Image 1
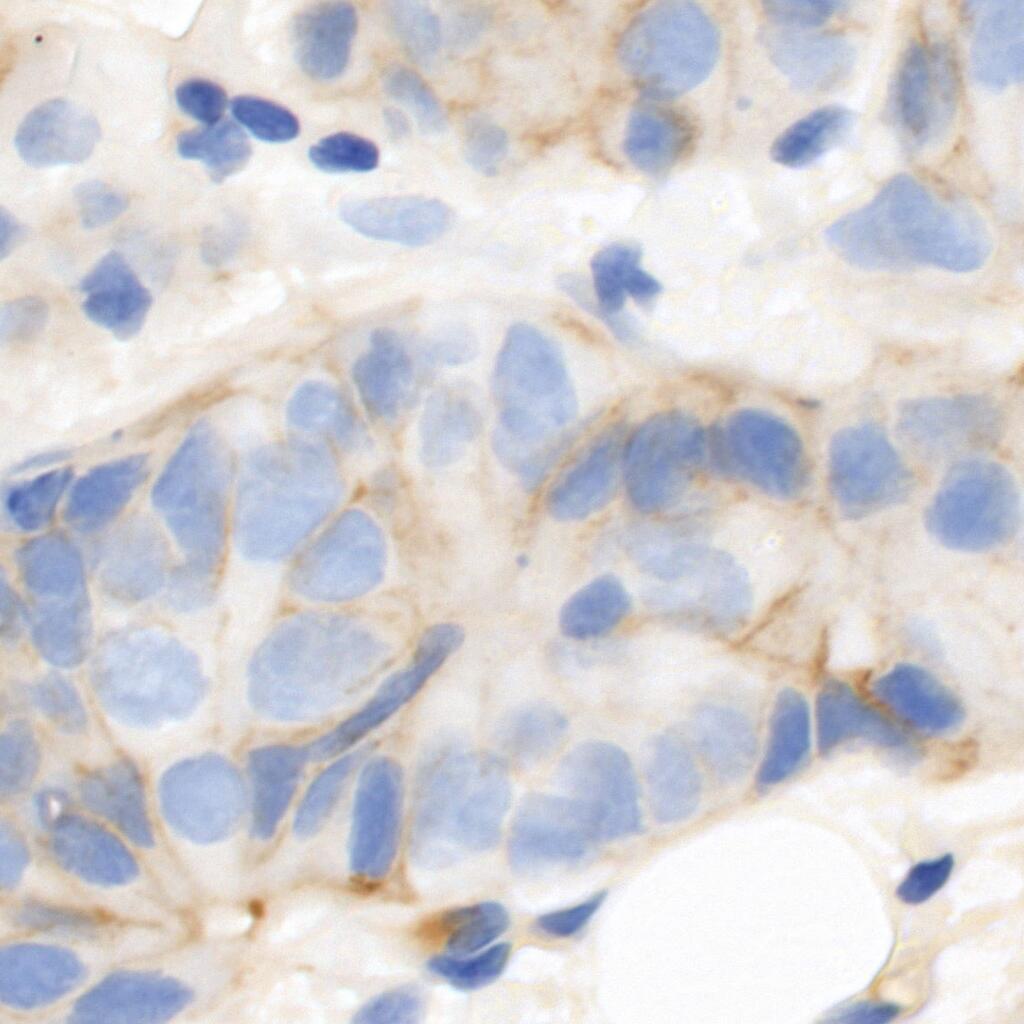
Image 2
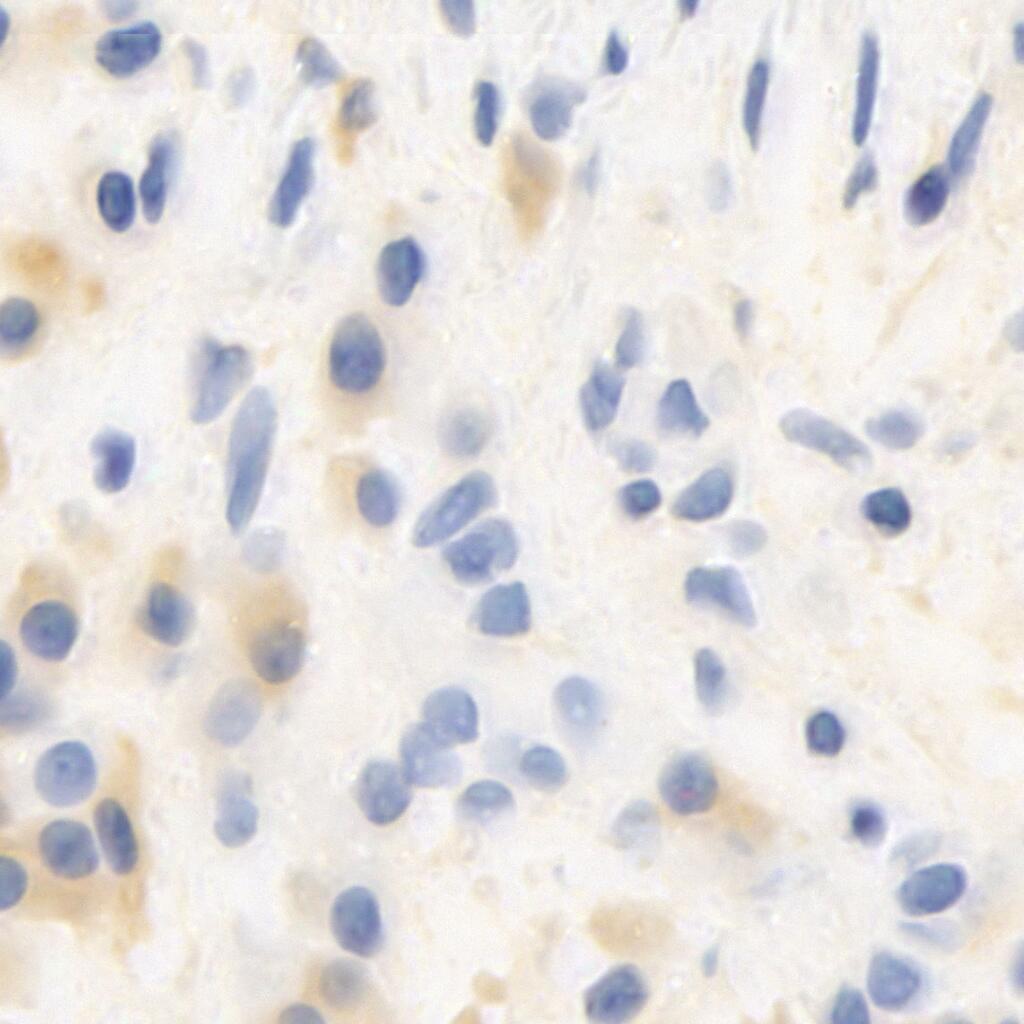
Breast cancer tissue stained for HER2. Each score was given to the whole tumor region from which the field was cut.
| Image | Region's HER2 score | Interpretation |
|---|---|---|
| 1 | 1+ | negative |
| 2 | 1+ | negative |